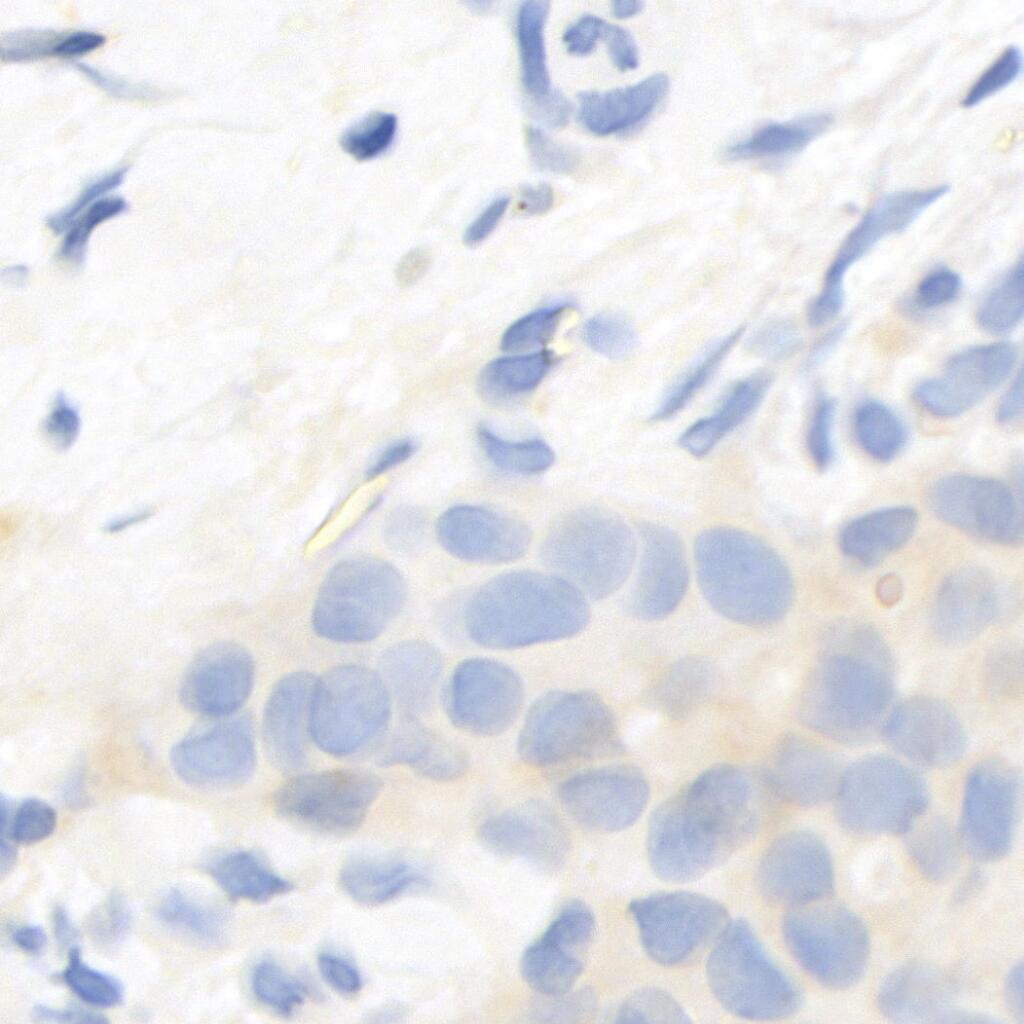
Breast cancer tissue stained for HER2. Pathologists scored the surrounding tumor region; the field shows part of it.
IHC score of the tumor region: 0
Interpretation: negative